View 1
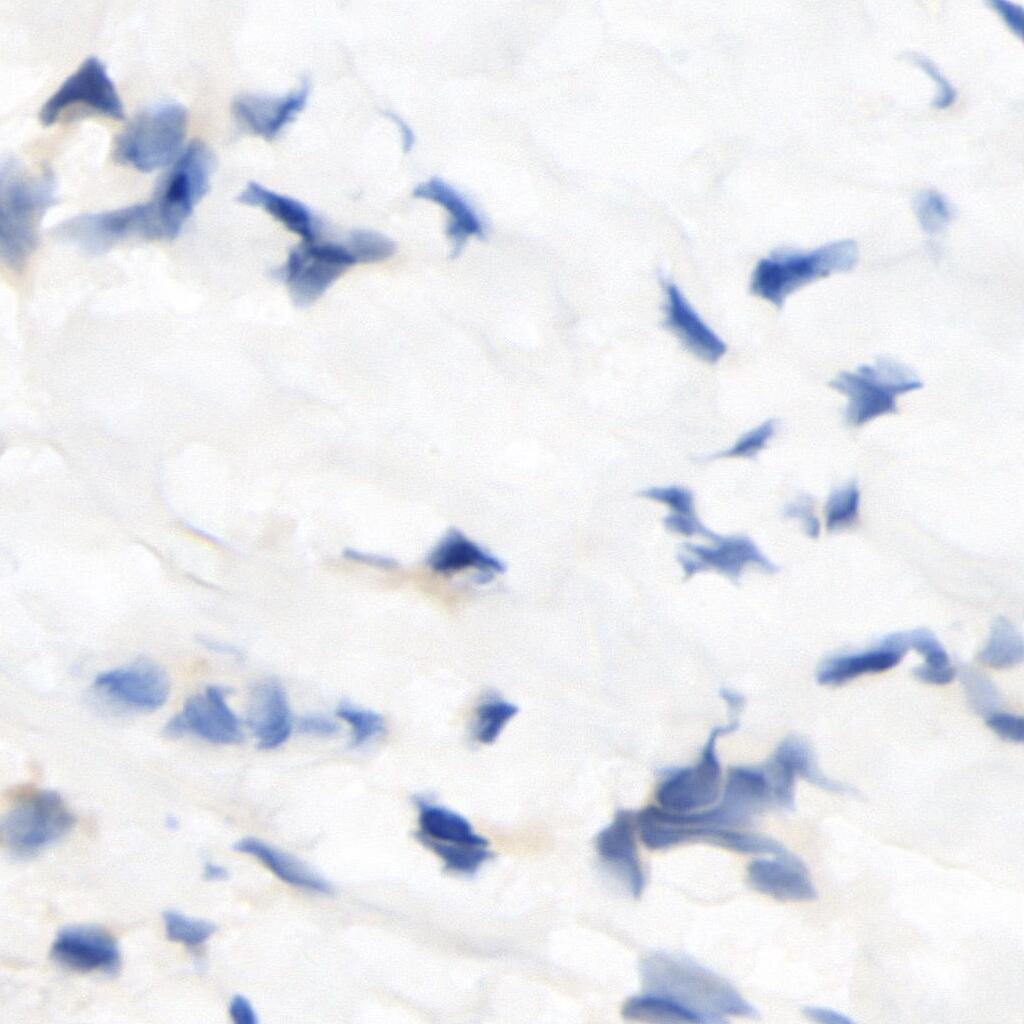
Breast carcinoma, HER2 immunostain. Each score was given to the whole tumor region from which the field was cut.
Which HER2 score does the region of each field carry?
Region's HER2 IHC score: 0, negative. A patient's HER2 score is read over the whole tumor, not one field.
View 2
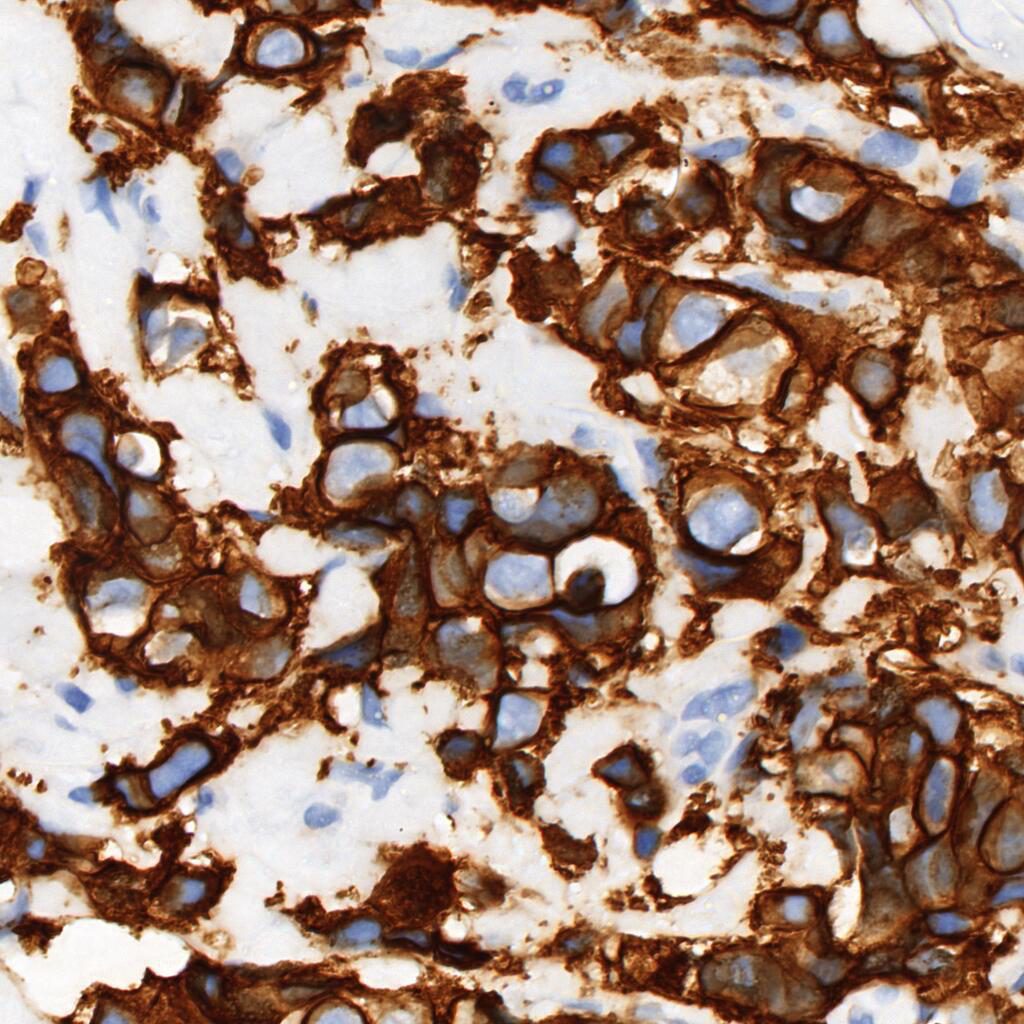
IHC score of the tumor region: 3+, positive.
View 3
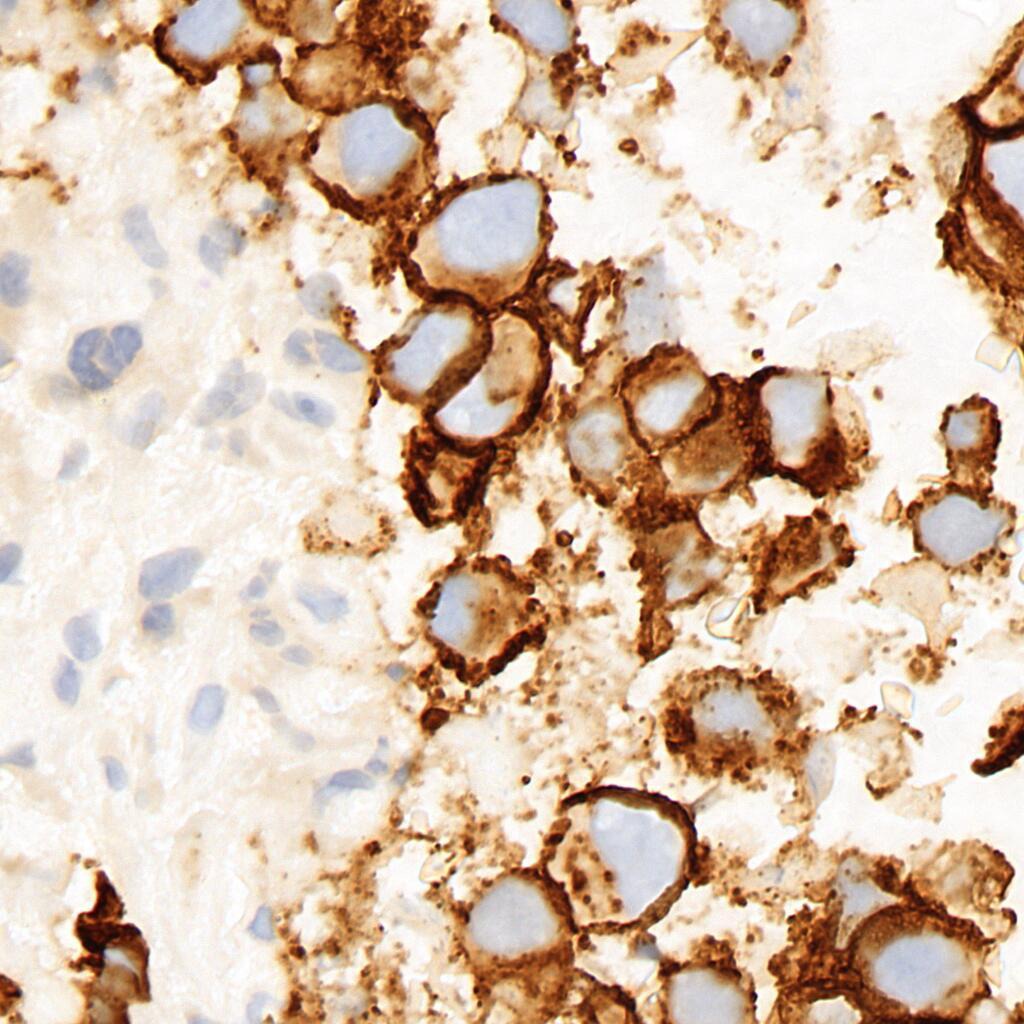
The region is positive for HER2 by immunohistochemistry (score 3+).